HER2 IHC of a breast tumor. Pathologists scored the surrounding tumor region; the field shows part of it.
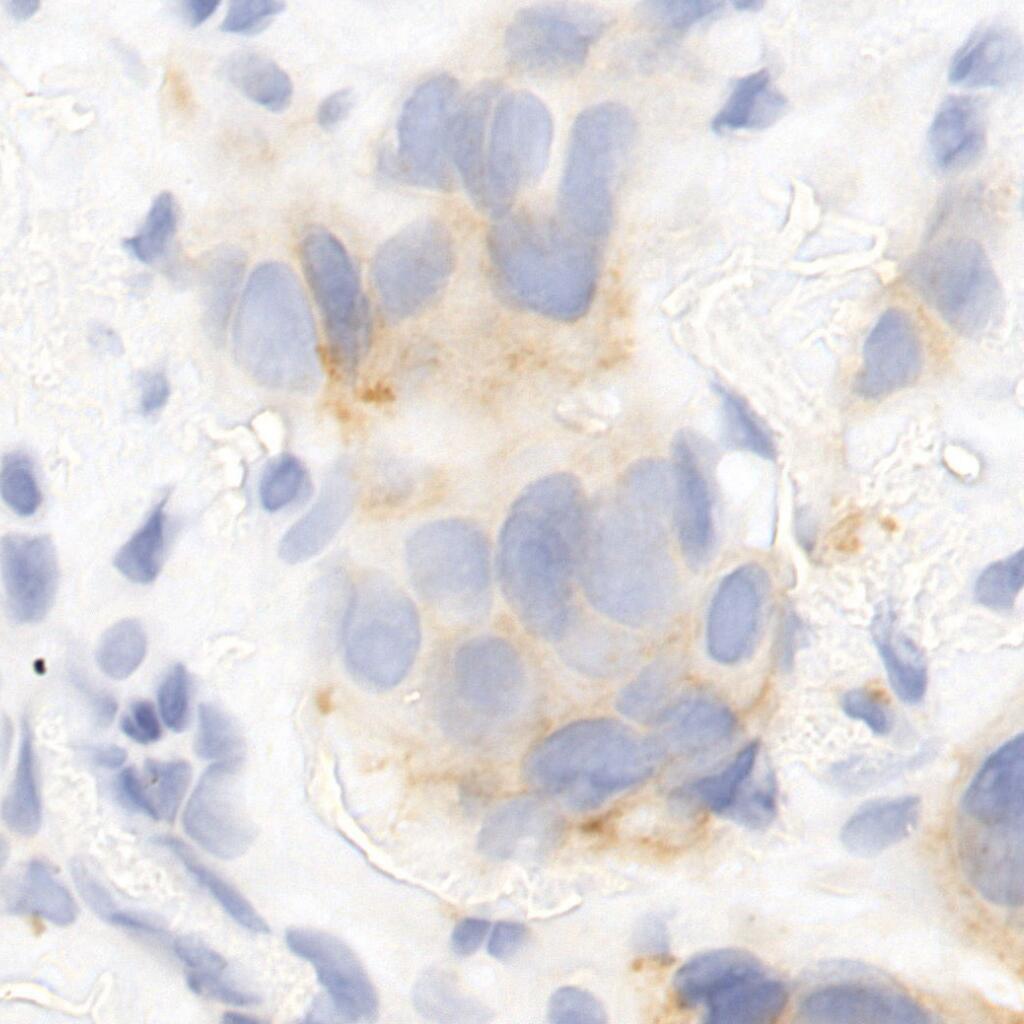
IHC score of the tumor region: 1+
Interpretation: negative